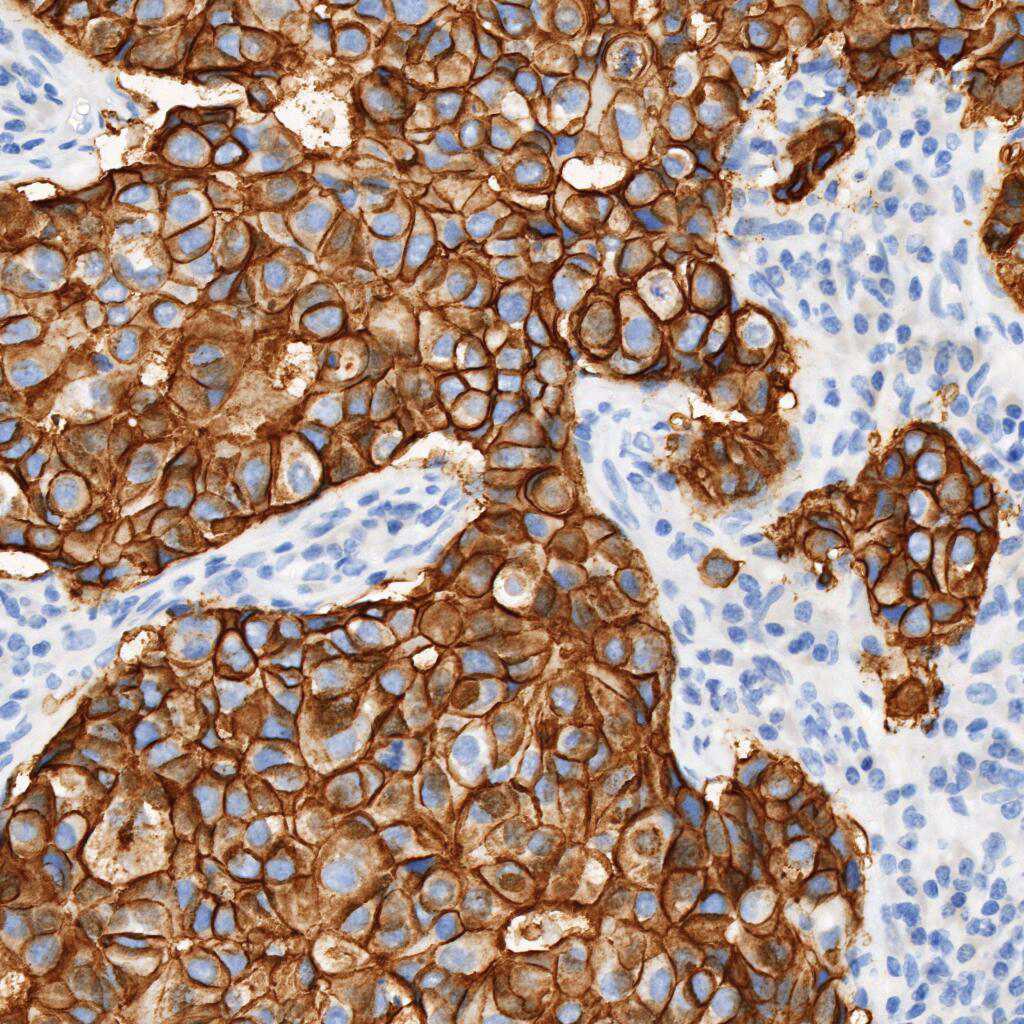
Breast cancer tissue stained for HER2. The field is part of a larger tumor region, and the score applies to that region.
IHC score of the tumor region: 3+
Interpretation: positive